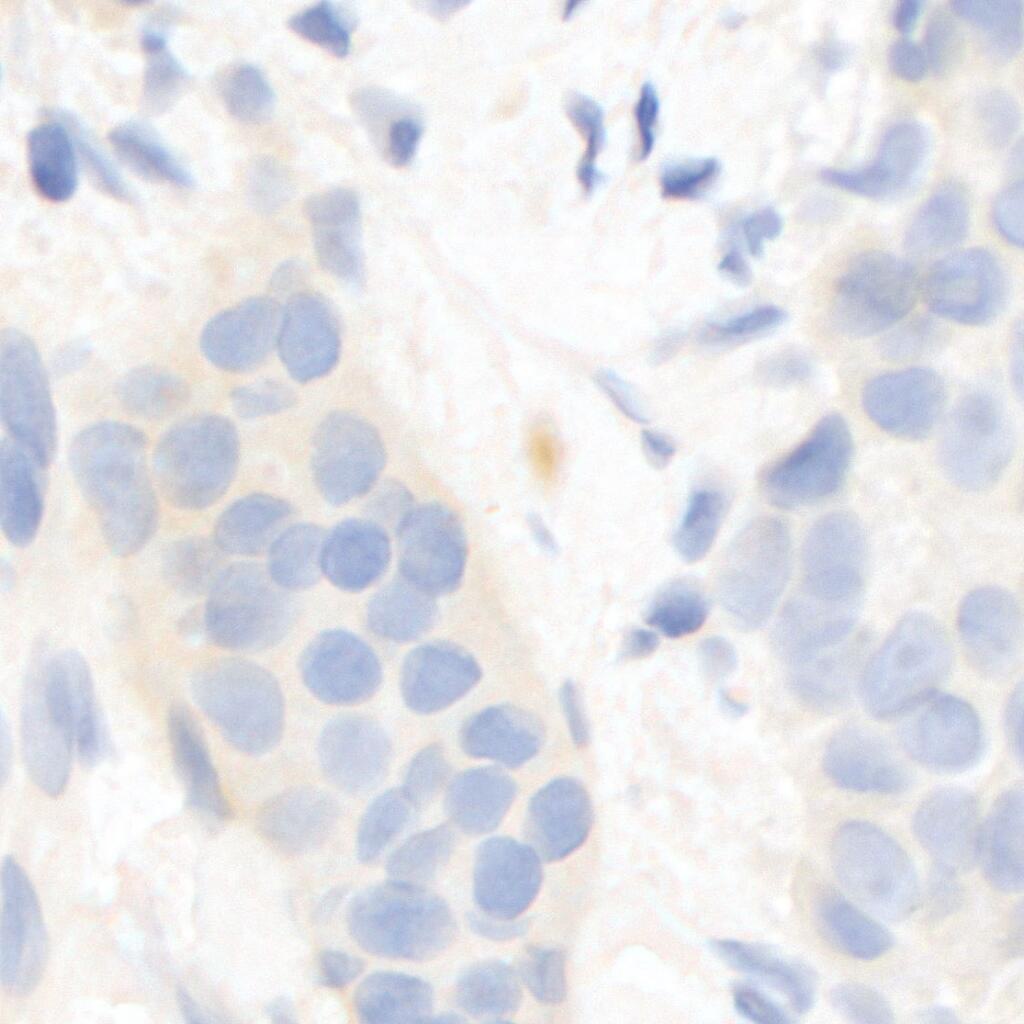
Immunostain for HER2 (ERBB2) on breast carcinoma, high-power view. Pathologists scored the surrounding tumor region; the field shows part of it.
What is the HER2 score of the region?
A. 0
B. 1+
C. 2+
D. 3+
A. 0